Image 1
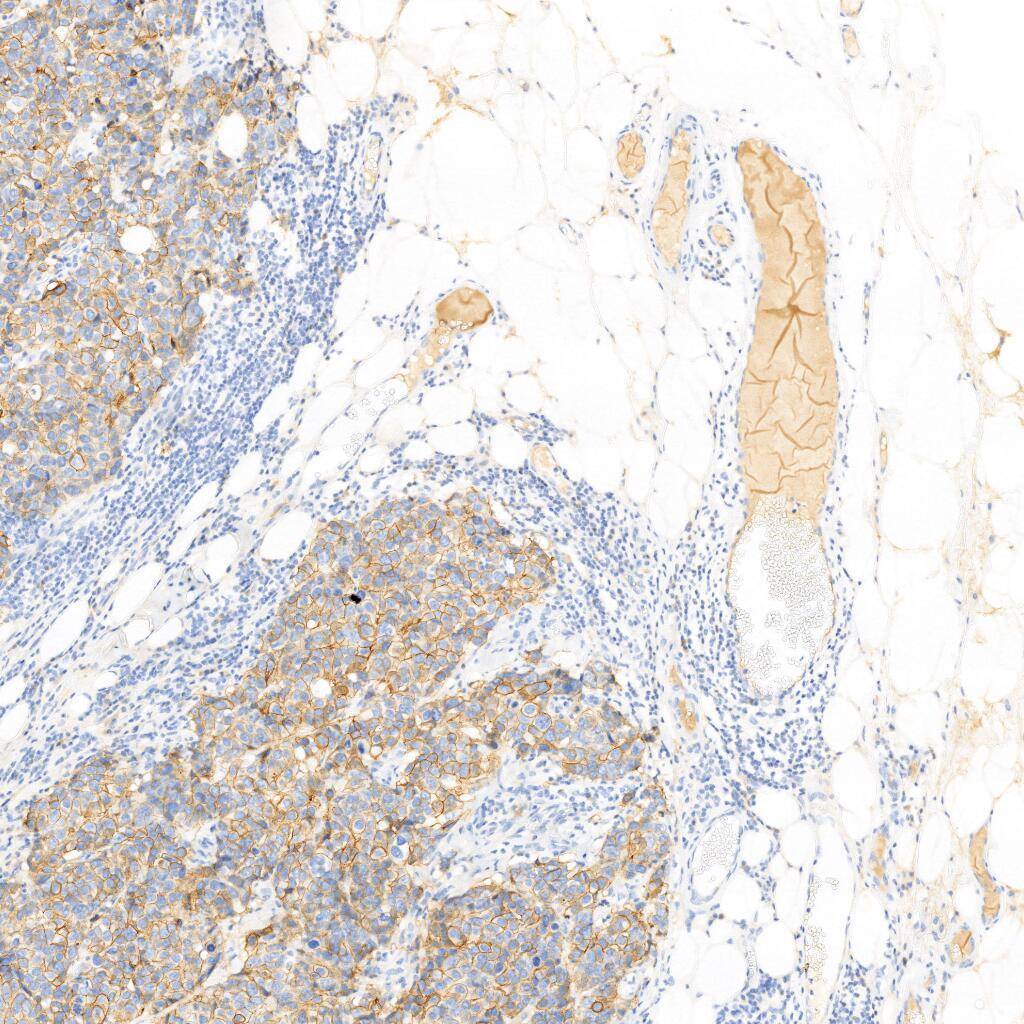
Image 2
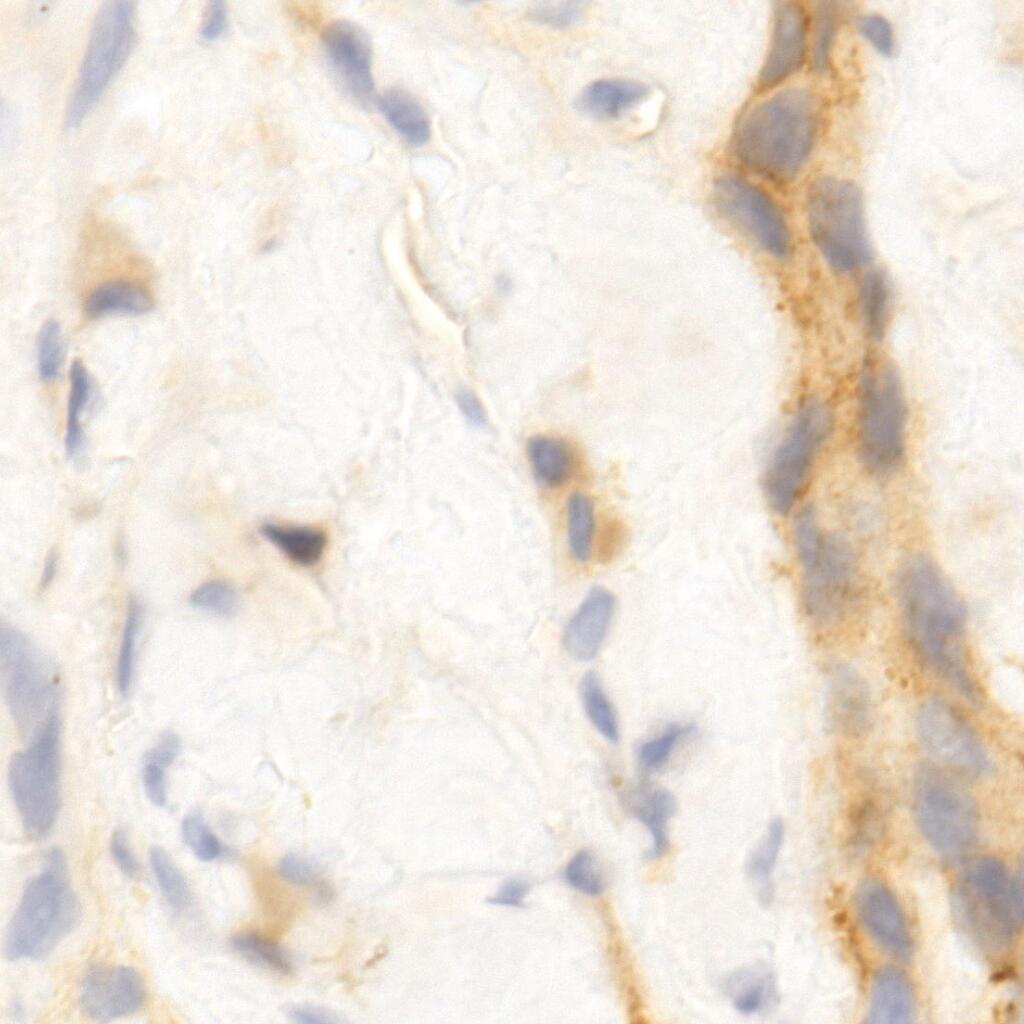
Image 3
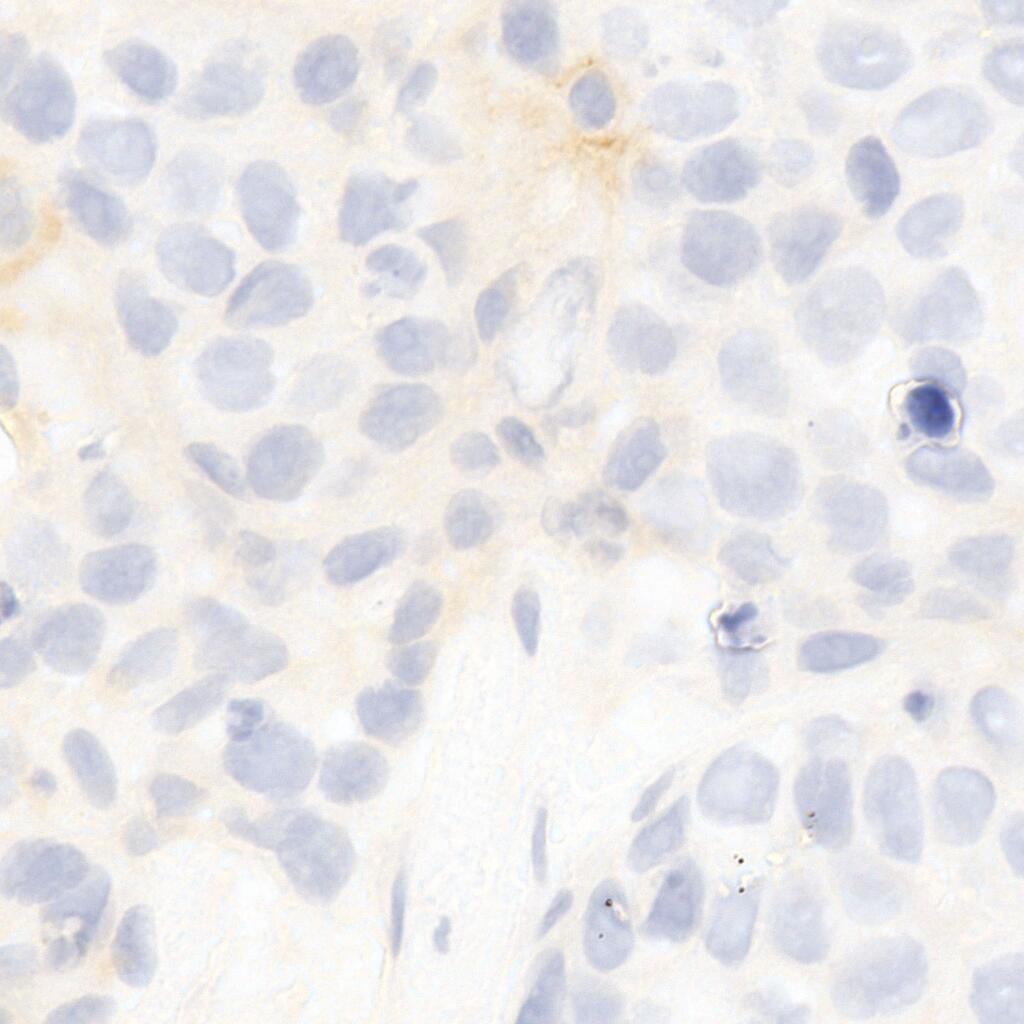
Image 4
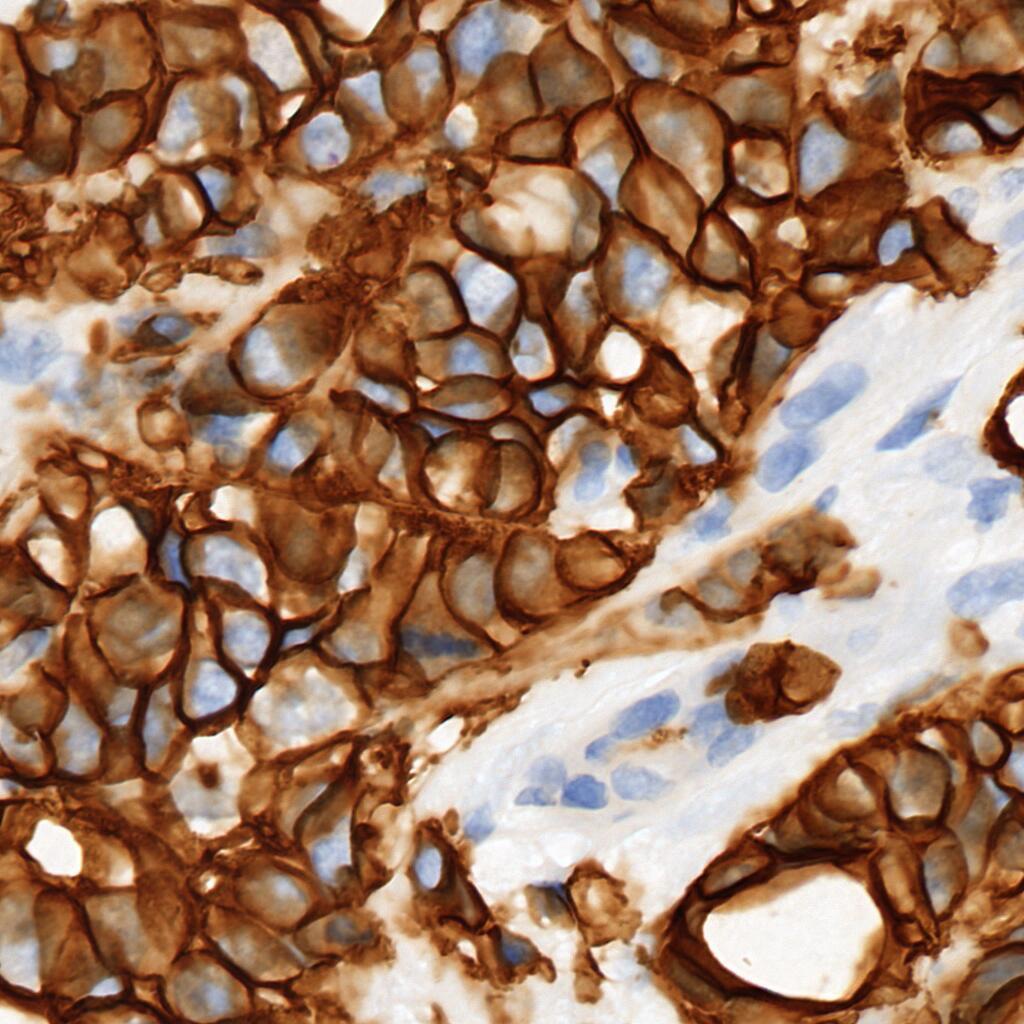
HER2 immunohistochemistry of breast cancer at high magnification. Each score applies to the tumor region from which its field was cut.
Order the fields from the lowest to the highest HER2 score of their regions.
Image 3 (0), Image 2 (1+), Image 1 (2+), Image 4 (3+).
Image 1: equivocal.
Image 2: negative.
Image 3: negative.
Image 4: positive.